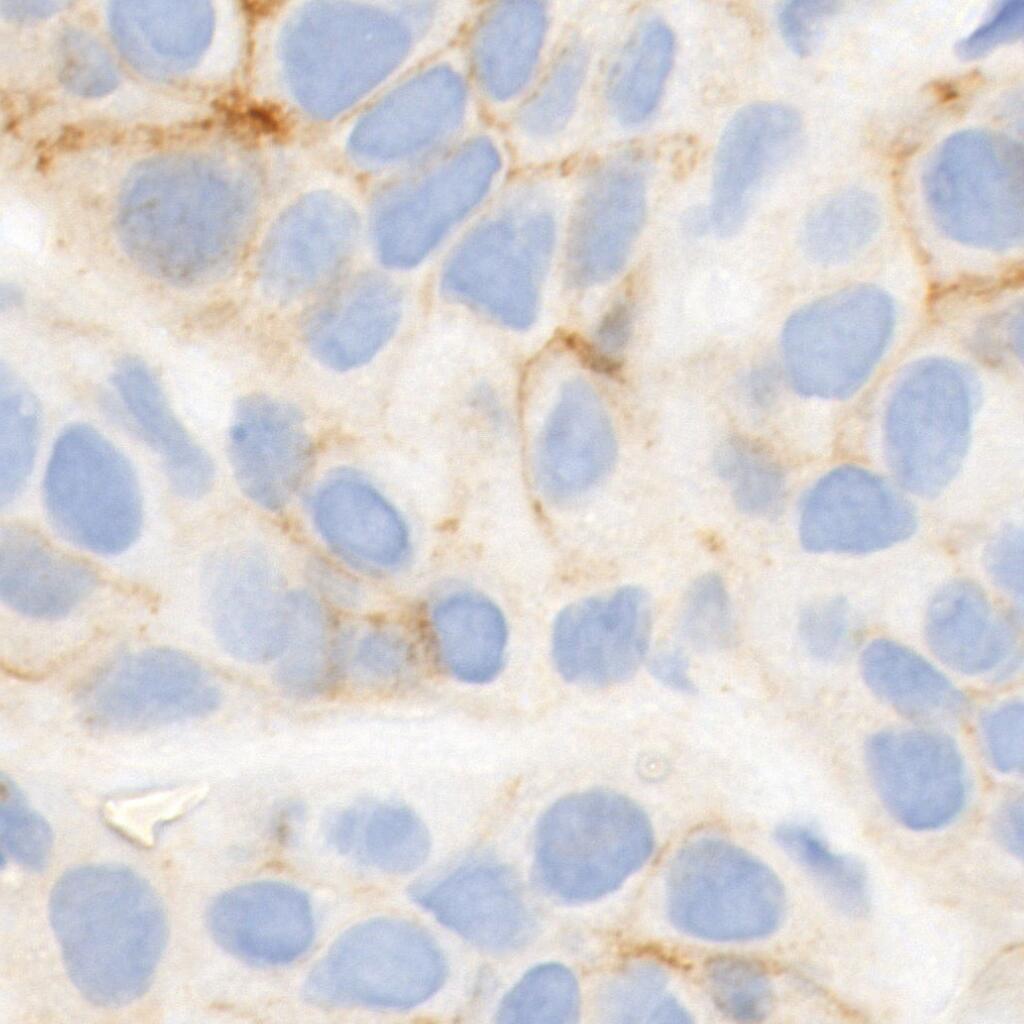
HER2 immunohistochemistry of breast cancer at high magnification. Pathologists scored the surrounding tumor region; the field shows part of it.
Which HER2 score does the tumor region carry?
The region scores 1+, which is negative.